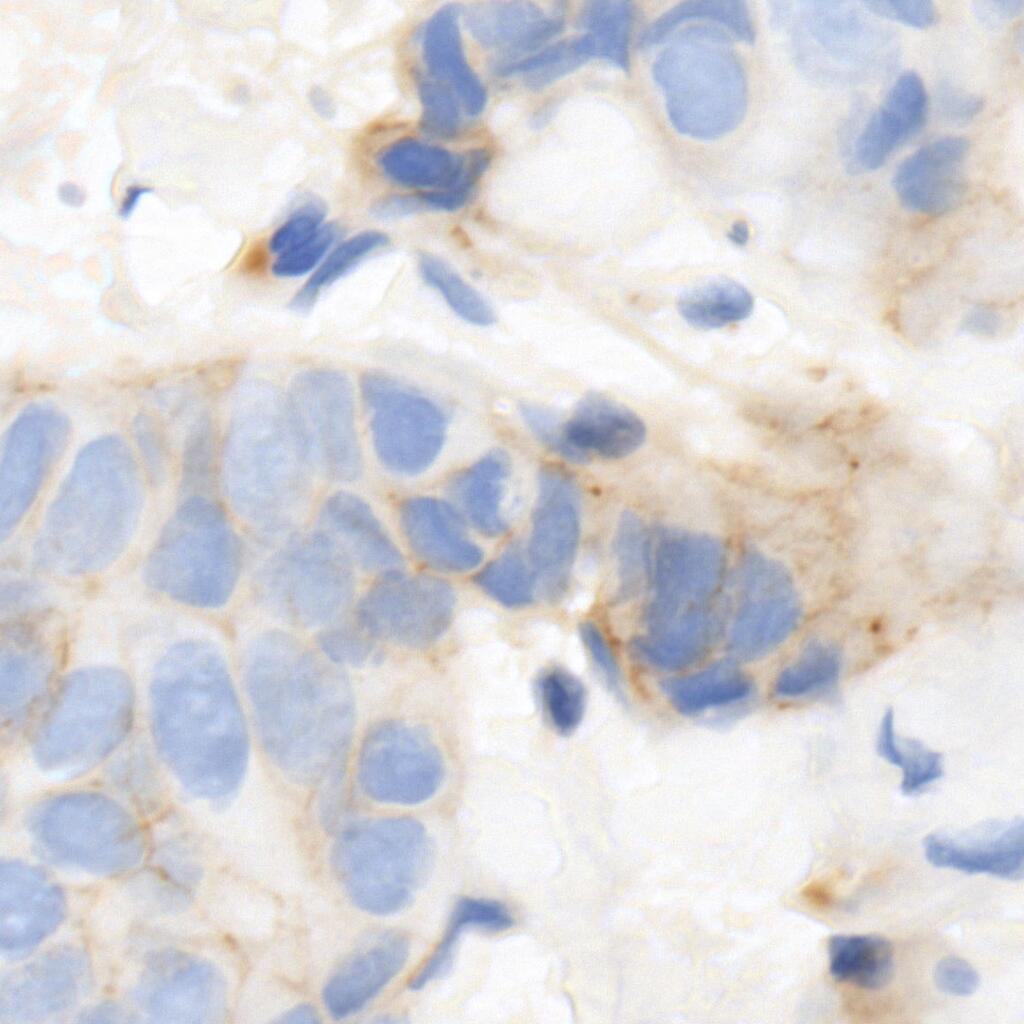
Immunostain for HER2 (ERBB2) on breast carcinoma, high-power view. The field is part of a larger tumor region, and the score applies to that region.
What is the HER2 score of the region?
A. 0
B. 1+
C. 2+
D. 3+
B. 1+